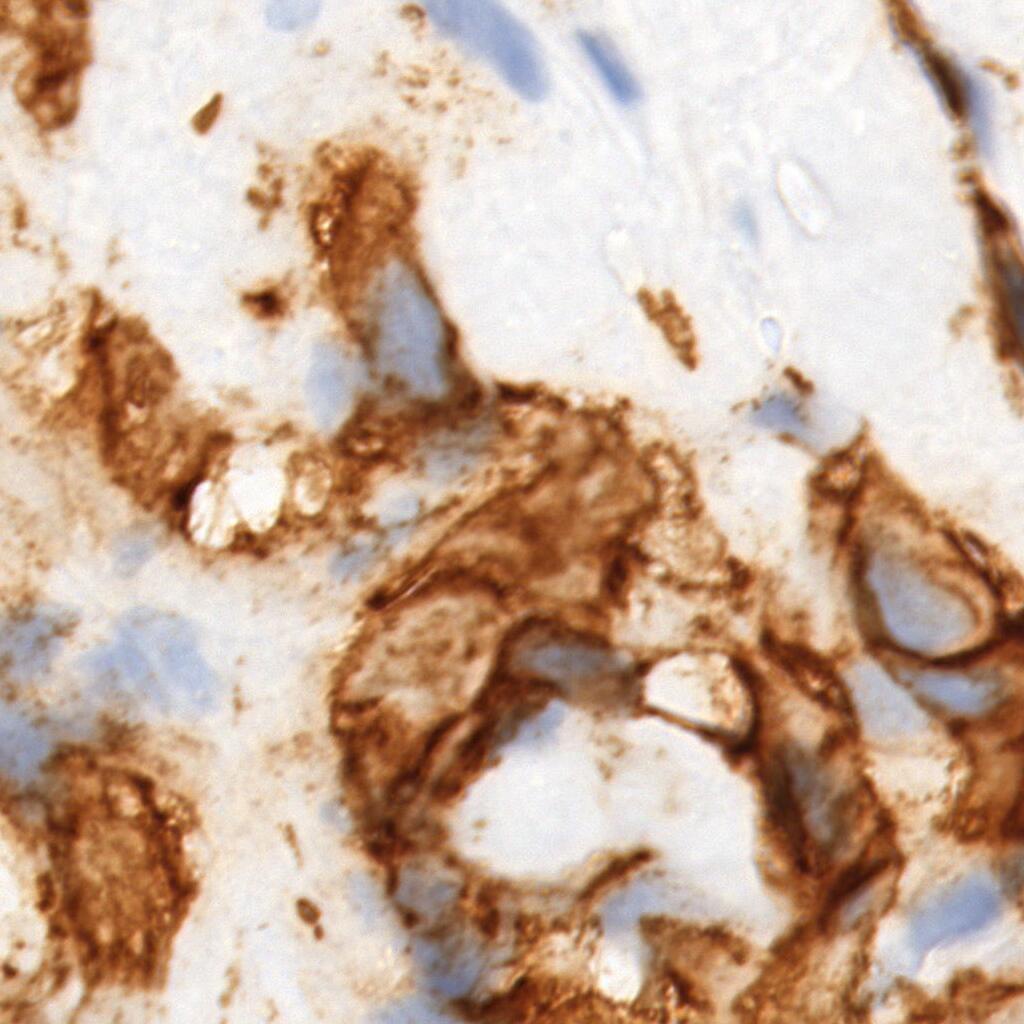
Immunostain for HER2 (ERBB2) on breast carcinoma, high-power view.
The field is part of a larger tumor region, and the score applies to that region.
IHC score of the tumor region: 3+
Interpretation: positive